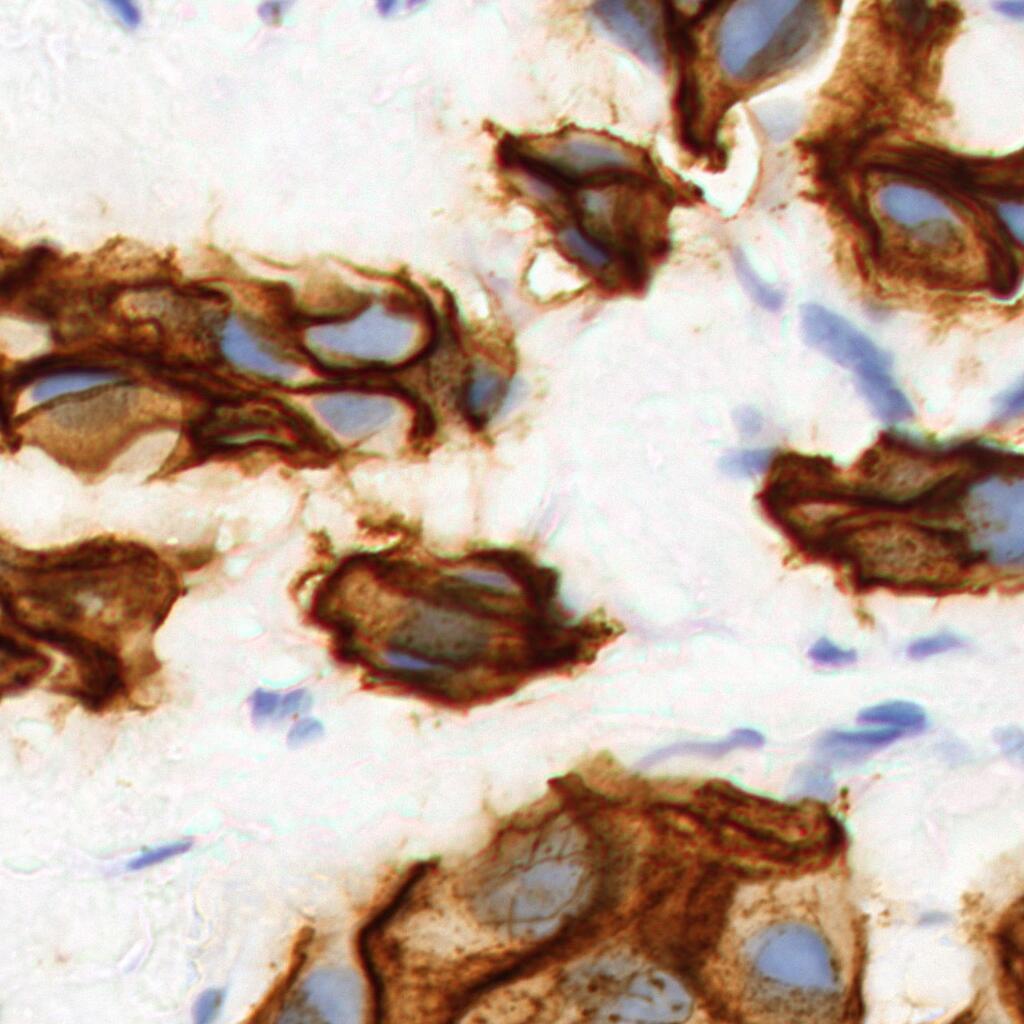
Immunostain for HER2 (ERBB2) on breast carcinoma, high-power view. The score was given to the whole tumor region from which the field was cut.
IHC score of the tumor region: 3+, positive. This score means strong, complete circumferential membrane staining in more than 10% of tumor cells.